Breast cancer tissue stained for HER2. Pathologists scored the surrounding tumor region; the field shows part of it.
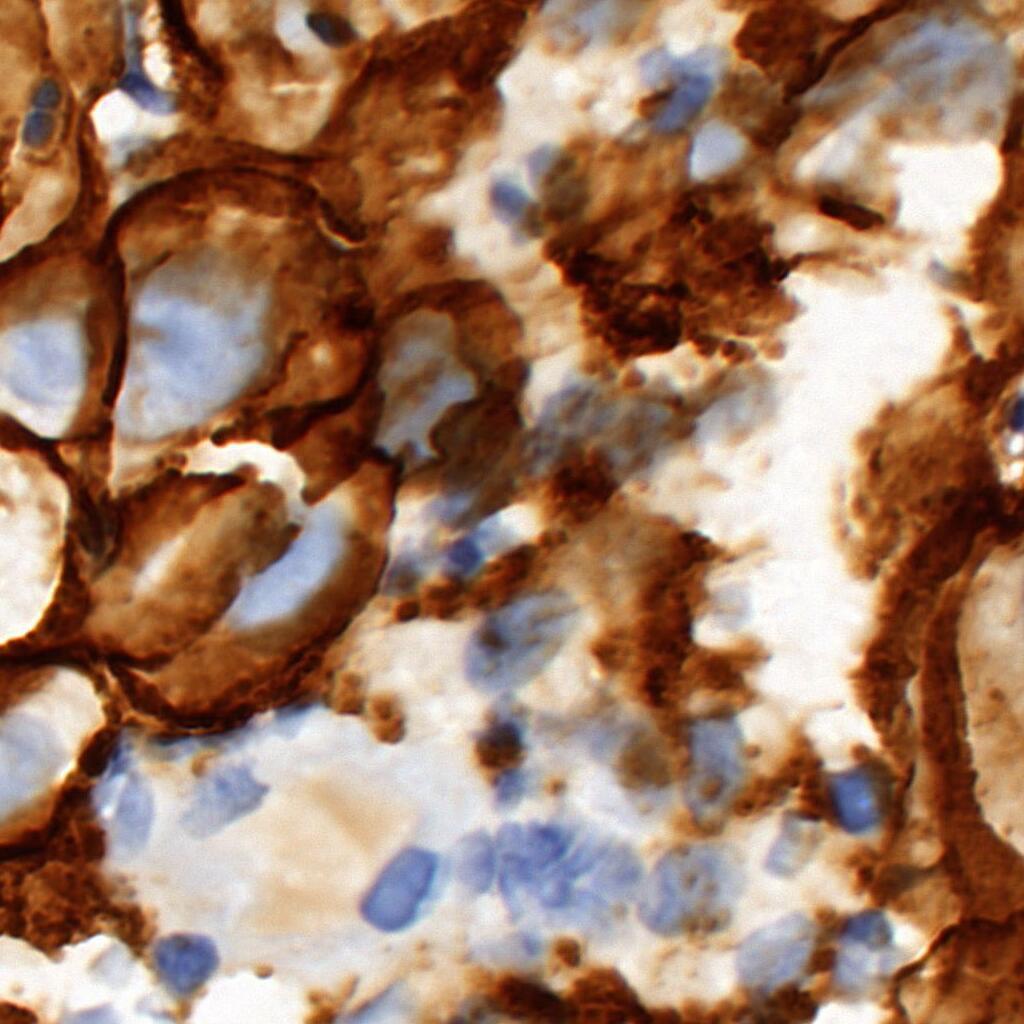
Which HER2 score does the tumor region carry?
IHC score of the tumor region: 3+, positive.